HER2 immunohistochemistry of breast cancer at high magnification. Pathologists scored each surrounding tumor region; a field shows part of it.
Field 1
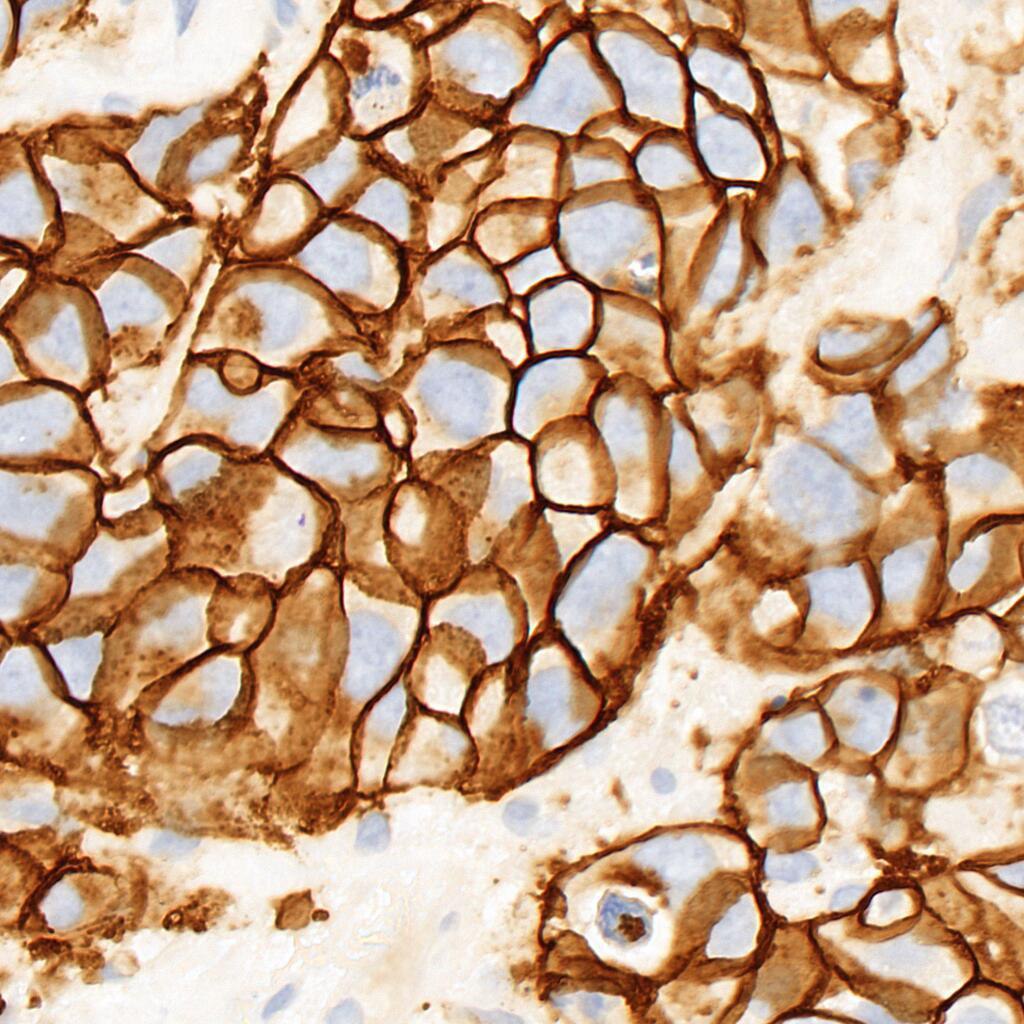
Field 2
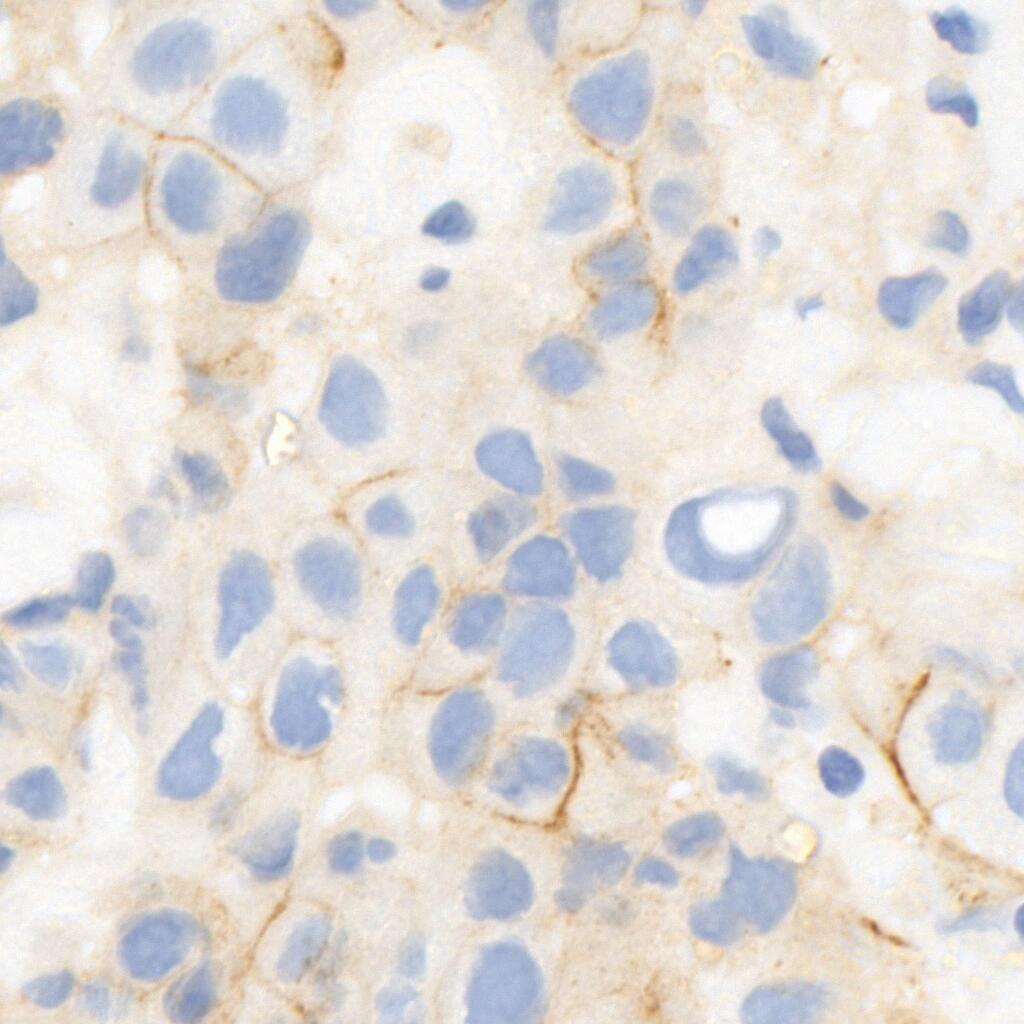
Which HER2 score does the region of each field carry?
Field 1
The region scores 3+, a score defined as strong, complete circumferential membrane staining in more than 10% of tumor cells. The result is positive.
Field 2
The region scores 1+, which is negative.